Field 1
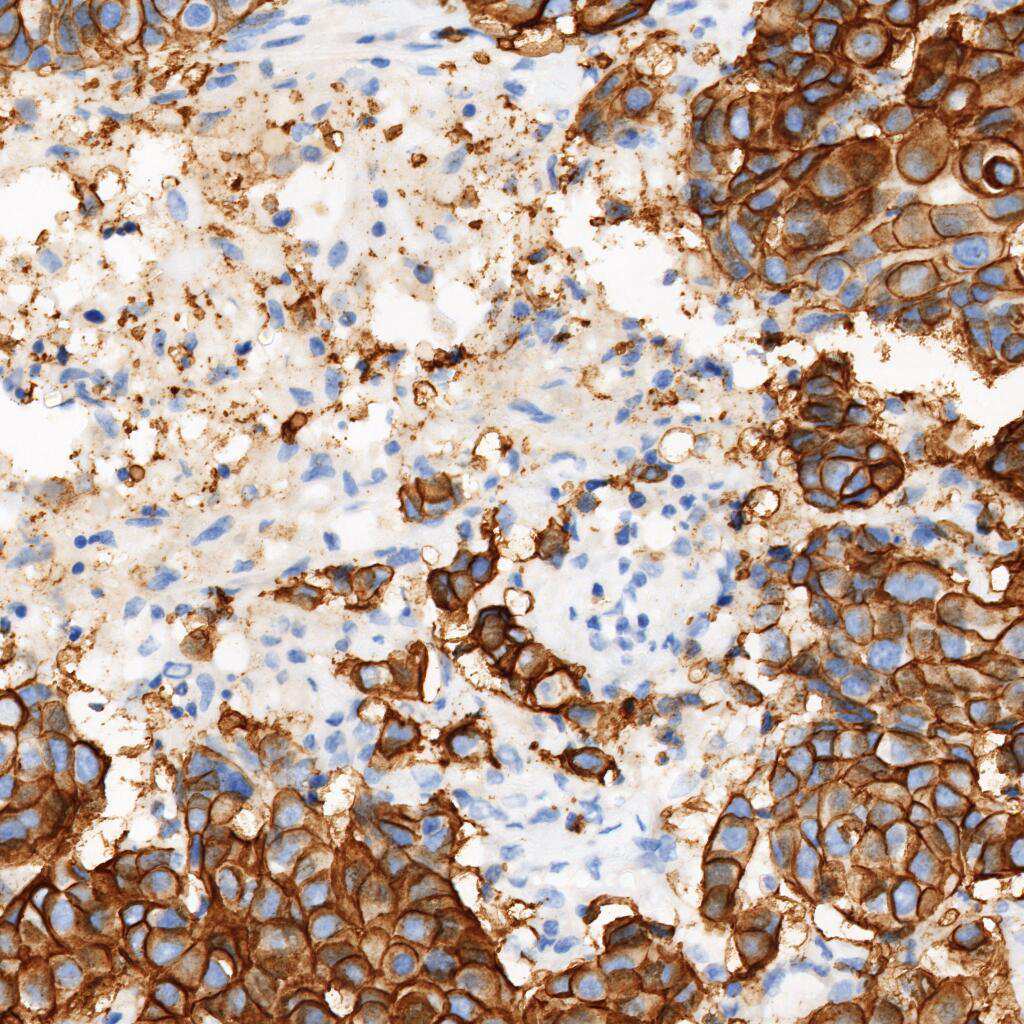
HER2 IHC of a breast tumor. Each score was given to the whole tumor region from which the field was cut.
{"region_her2_ihc_score": "3+", "interpretation": "positive"}
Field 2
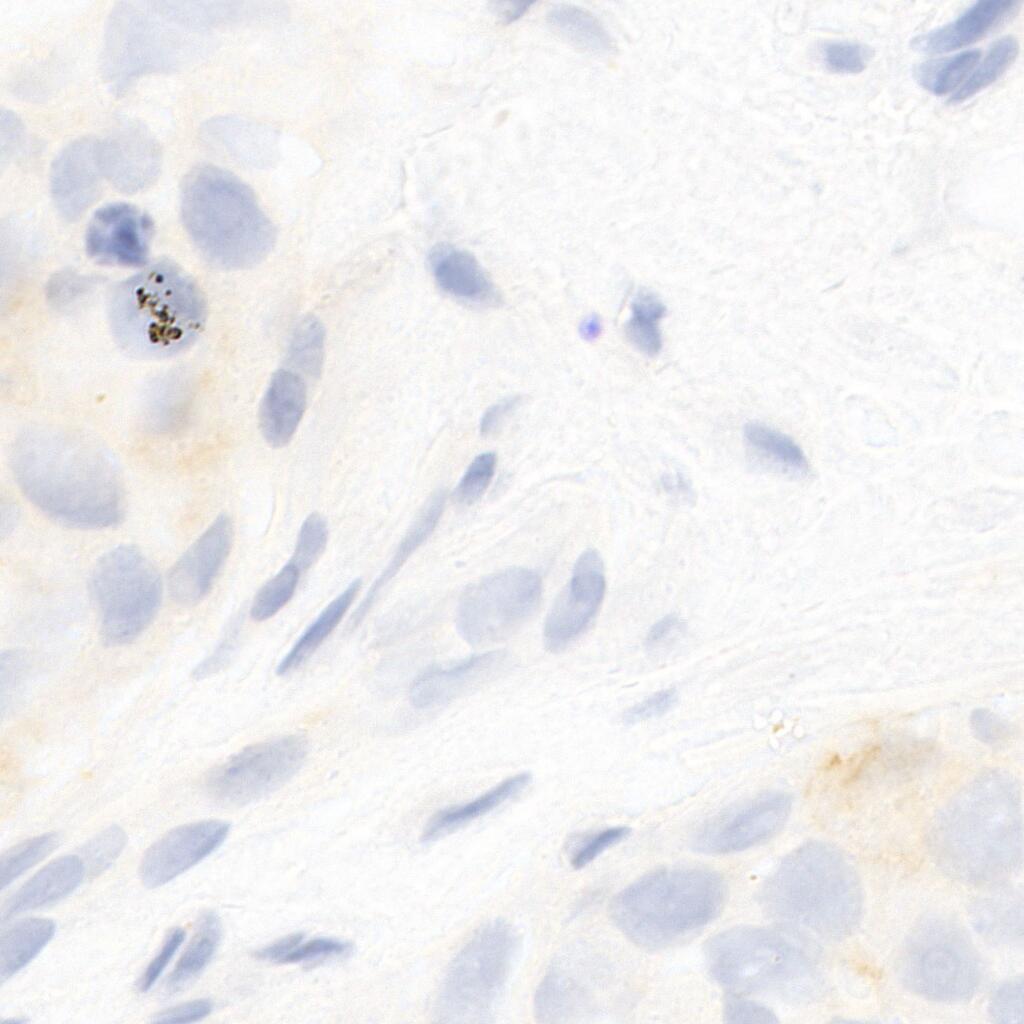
{"region_her2_ihc_score": "0", "interpretation": "negative"}
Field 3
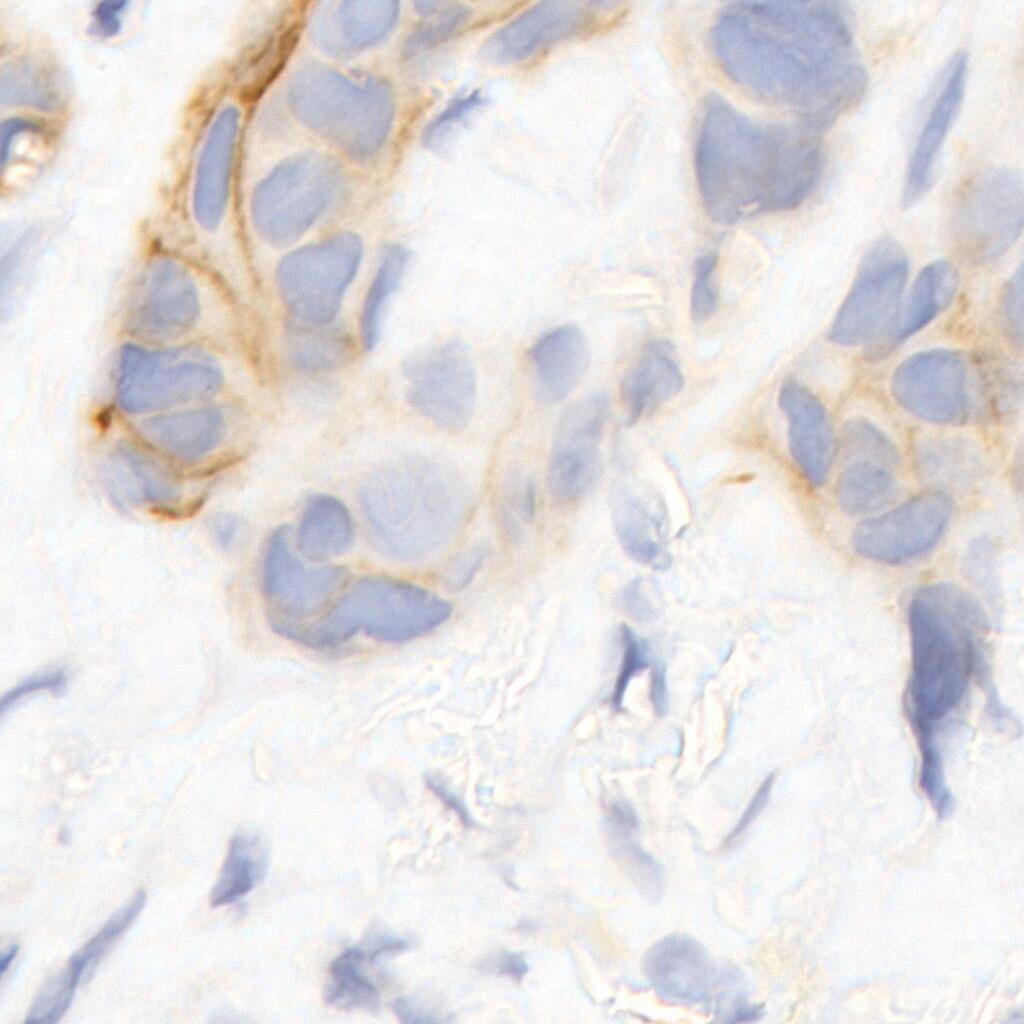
{"region_her2_ihc_score": "1+", "interpretation": "negative"}